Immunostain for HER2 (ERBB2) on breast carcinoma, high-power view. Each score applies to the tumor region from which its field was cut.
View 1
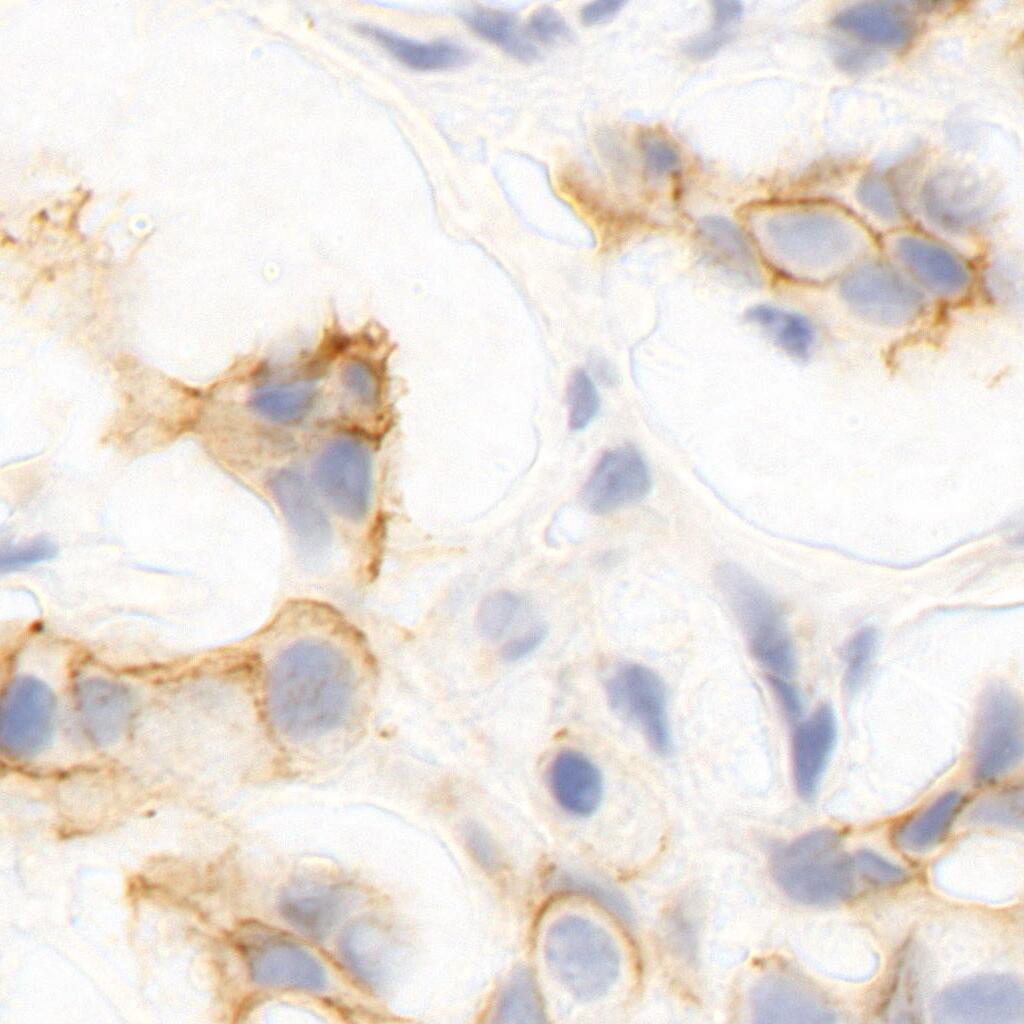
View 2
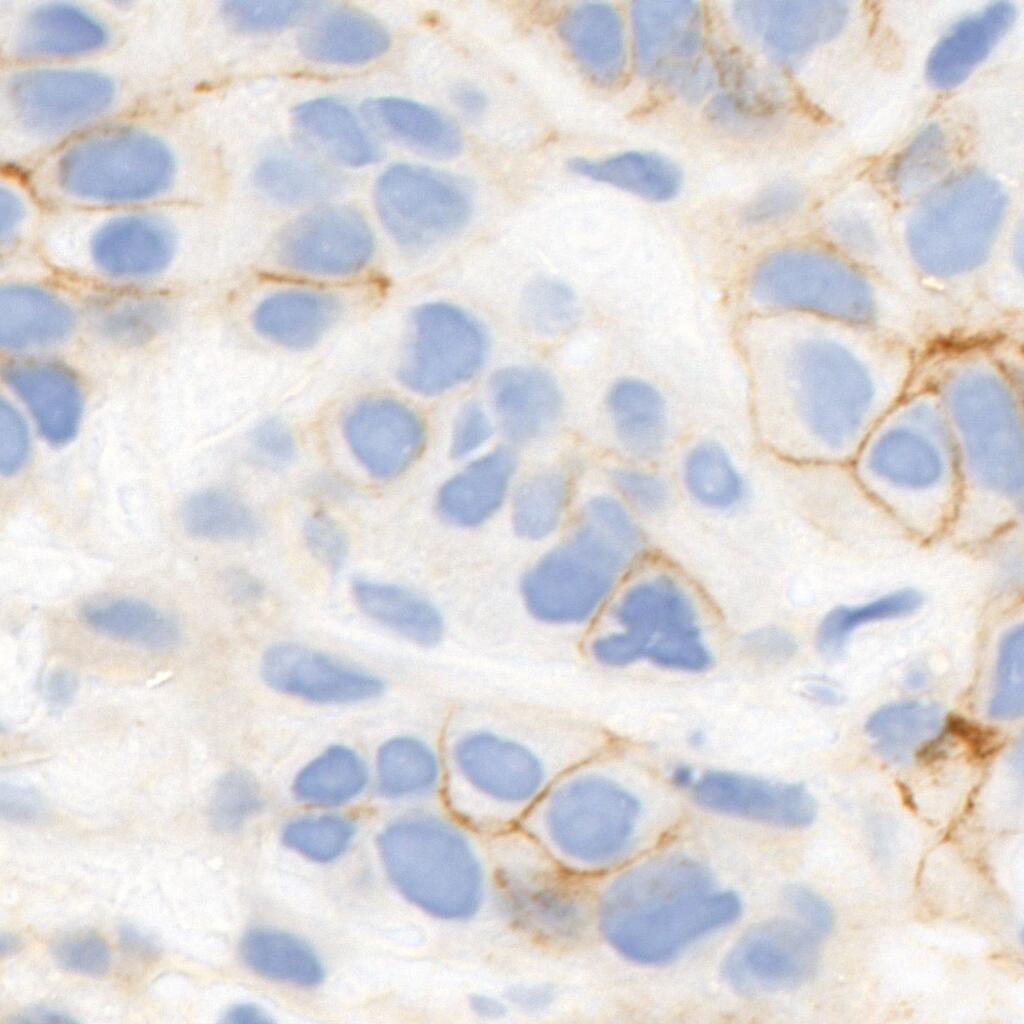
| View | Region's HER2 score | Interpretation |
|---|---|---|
| 1 | 1+ | negative |
| 2 | 1+ | negative |